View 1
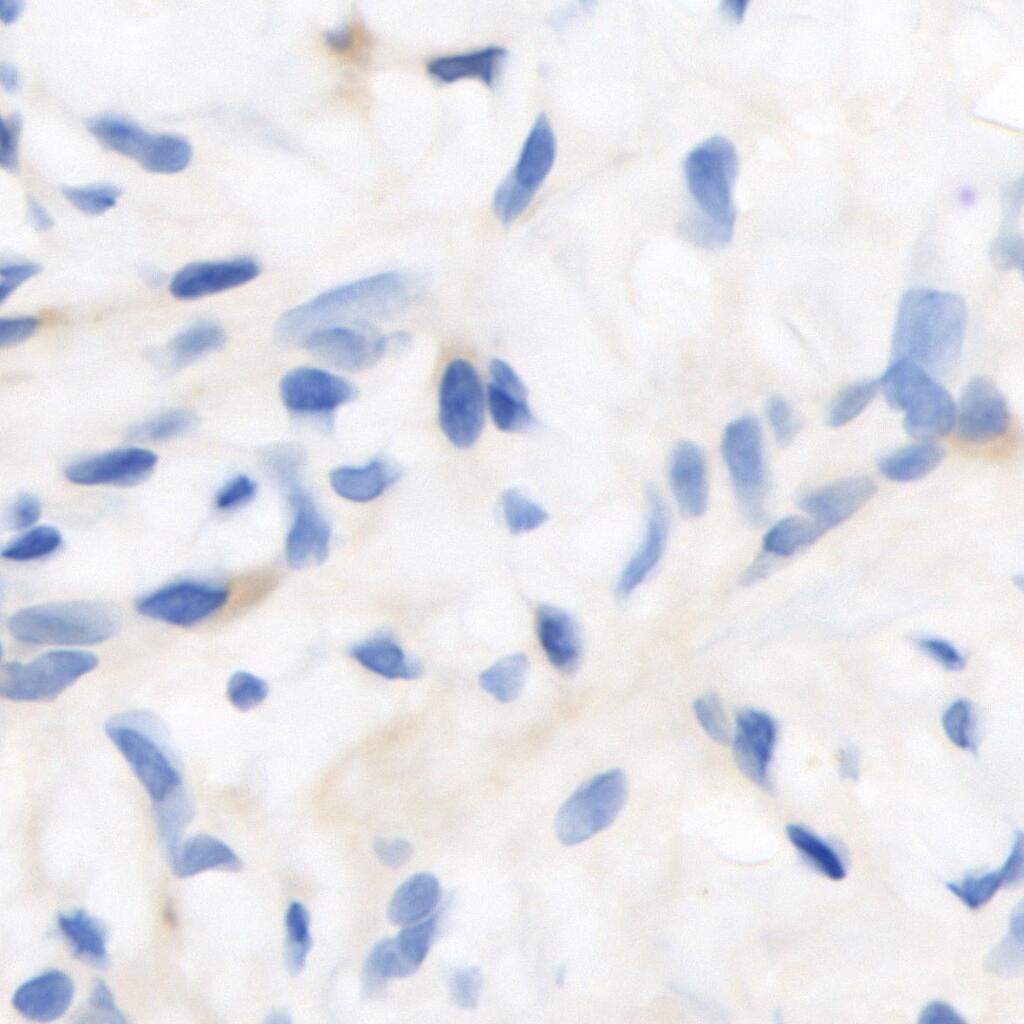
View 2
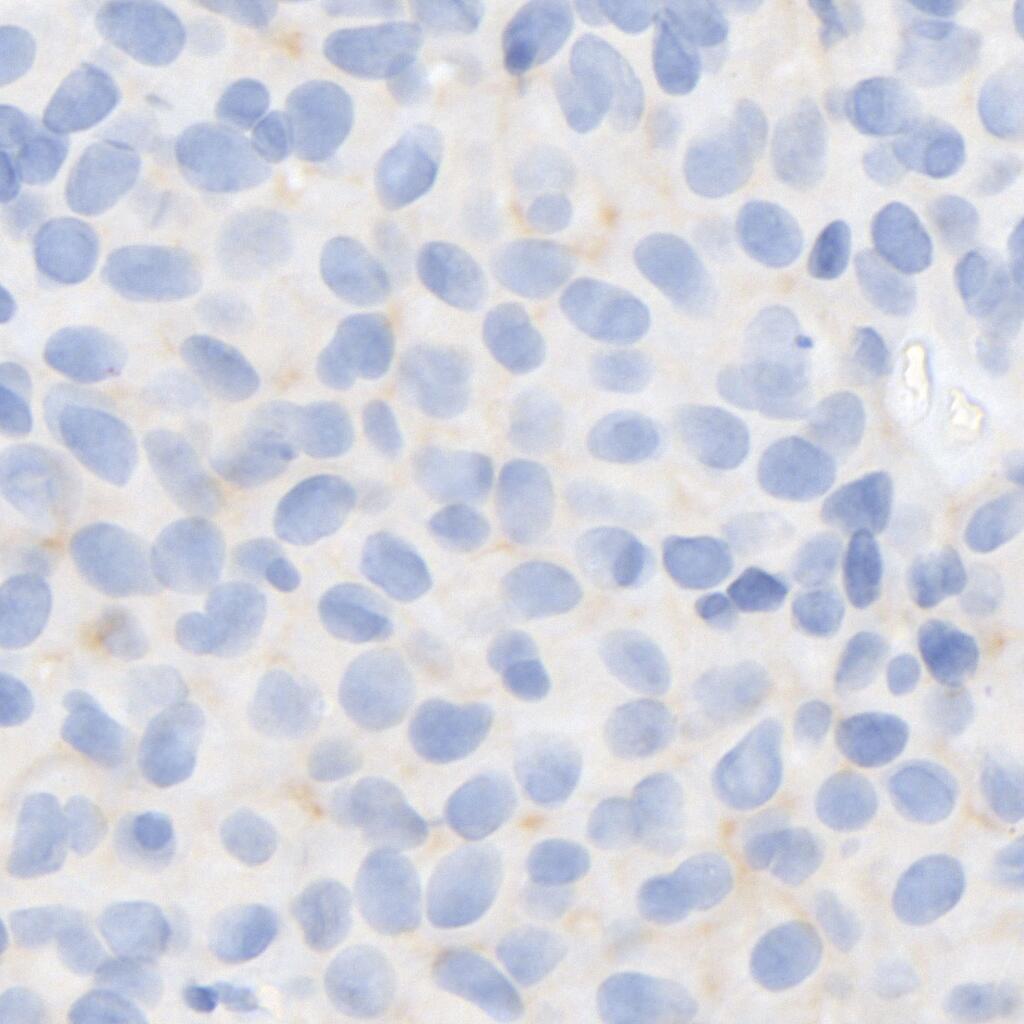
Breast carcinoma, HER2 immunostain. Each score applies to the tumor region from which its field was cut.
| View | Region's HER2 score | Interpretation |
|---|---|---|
| 1 | 0 | negative |
| 2 | 0 | negative |